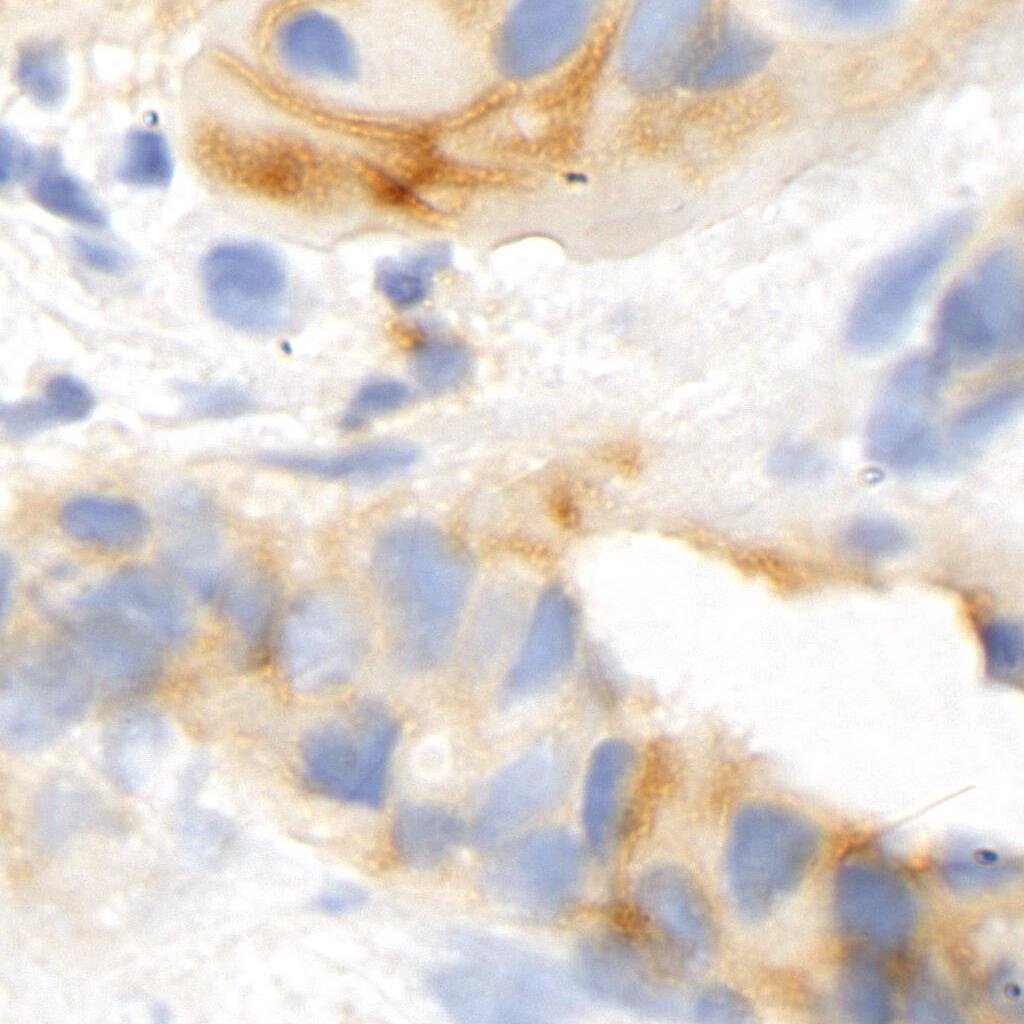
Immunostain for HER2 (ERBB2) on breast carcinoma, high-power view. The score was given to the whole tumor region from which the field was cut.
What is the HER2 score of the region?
The region is equivocal for HER2 by immunohistochemistry (score 2+).